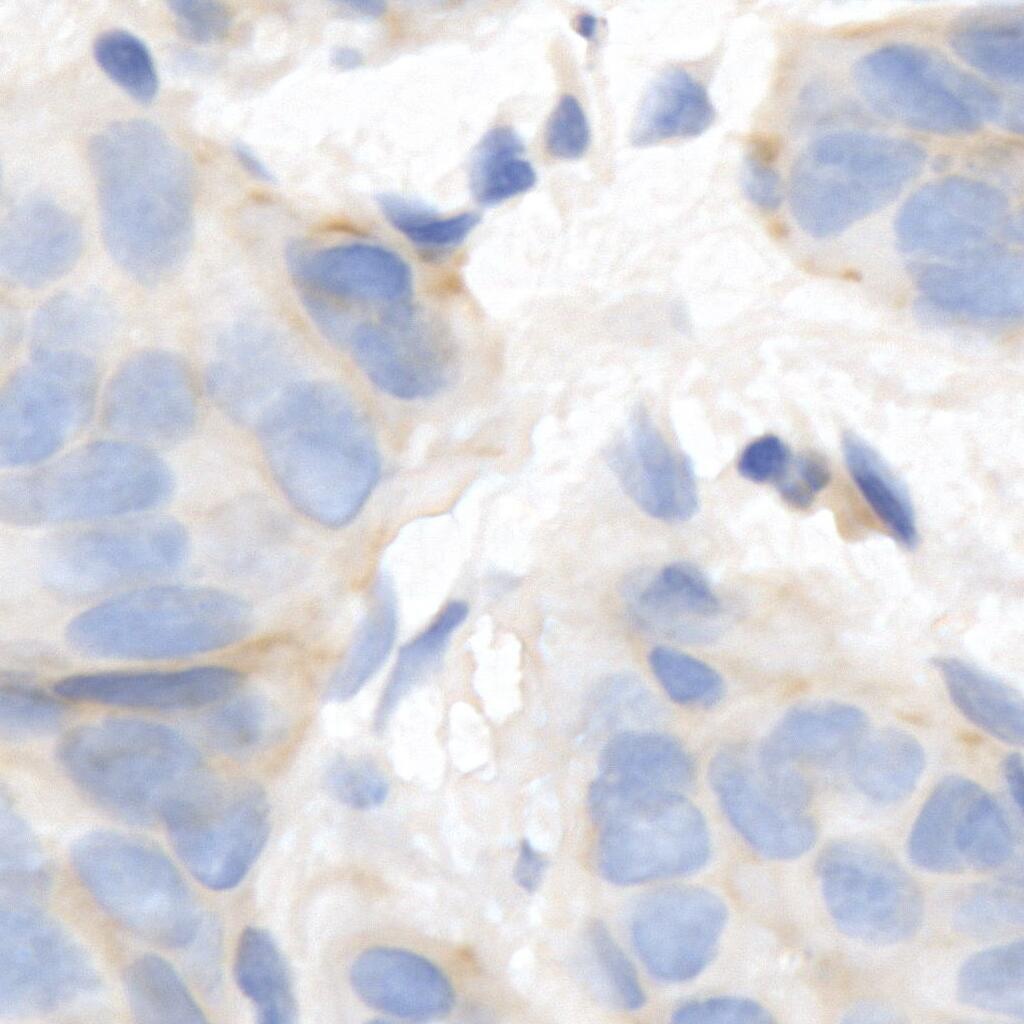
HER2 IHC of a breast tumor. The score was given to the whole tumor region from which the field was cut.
Region's HER2 IHC score: 1+
Interpretation: negative